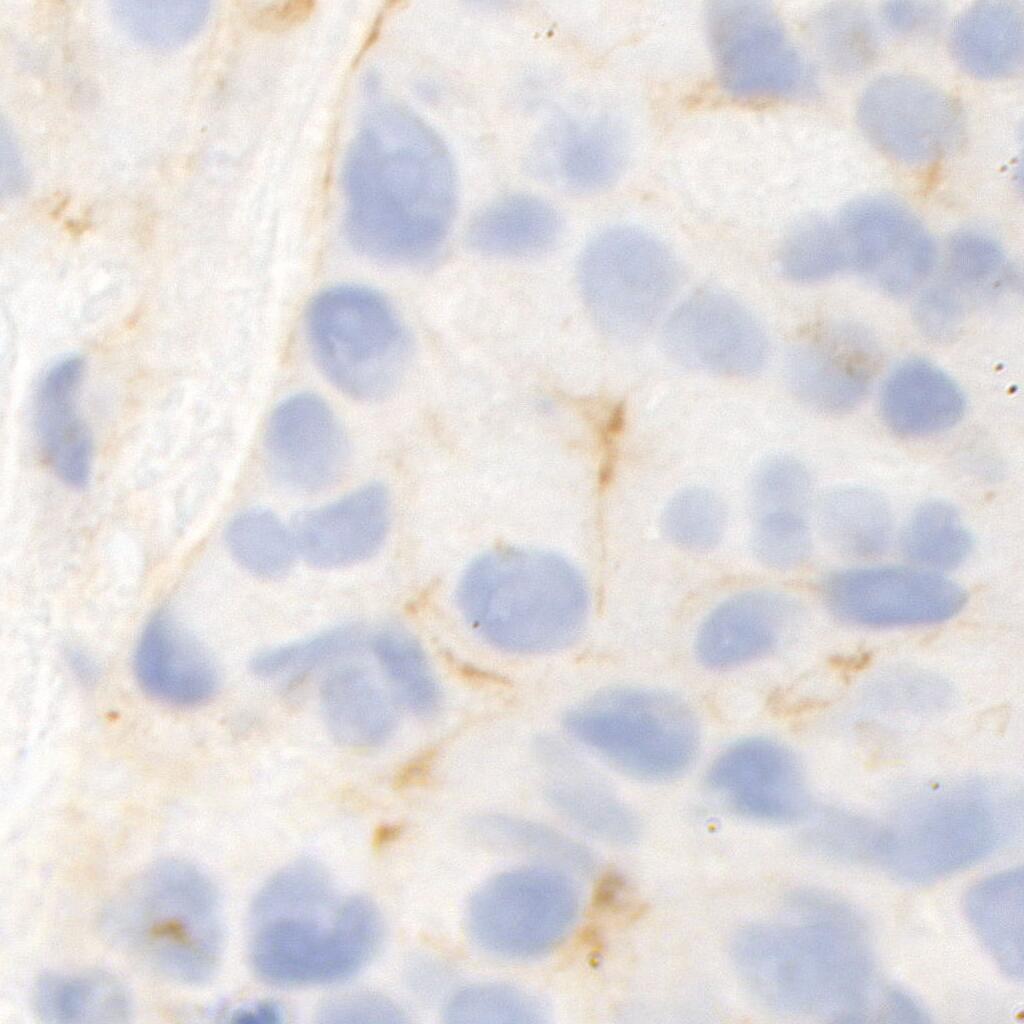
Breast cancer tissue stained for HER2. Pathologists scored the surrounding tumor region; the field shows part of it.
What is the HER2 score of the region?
IHC score of the tumor region: 1+, negative.